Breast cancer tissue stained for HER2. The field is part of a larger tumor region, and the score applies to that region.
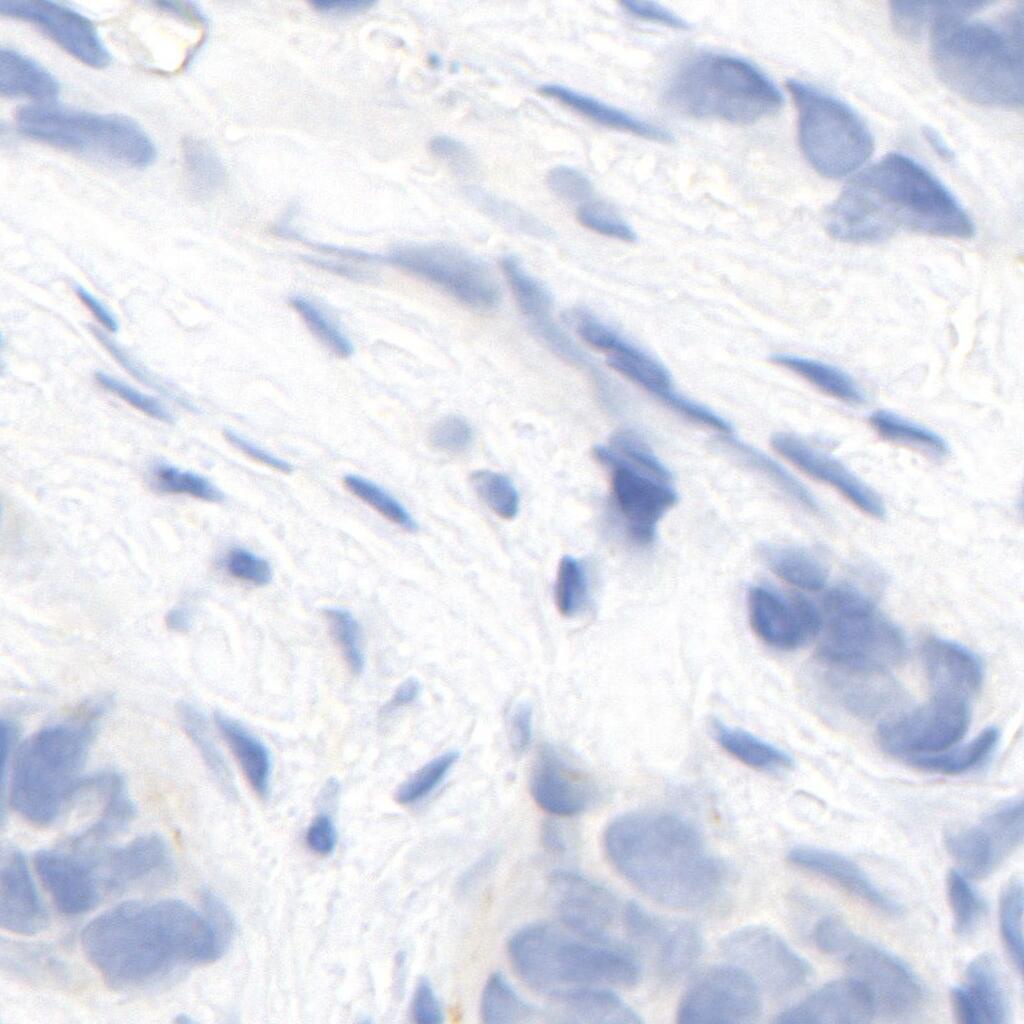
HER2 score of the region: 0
Interpretation: negative